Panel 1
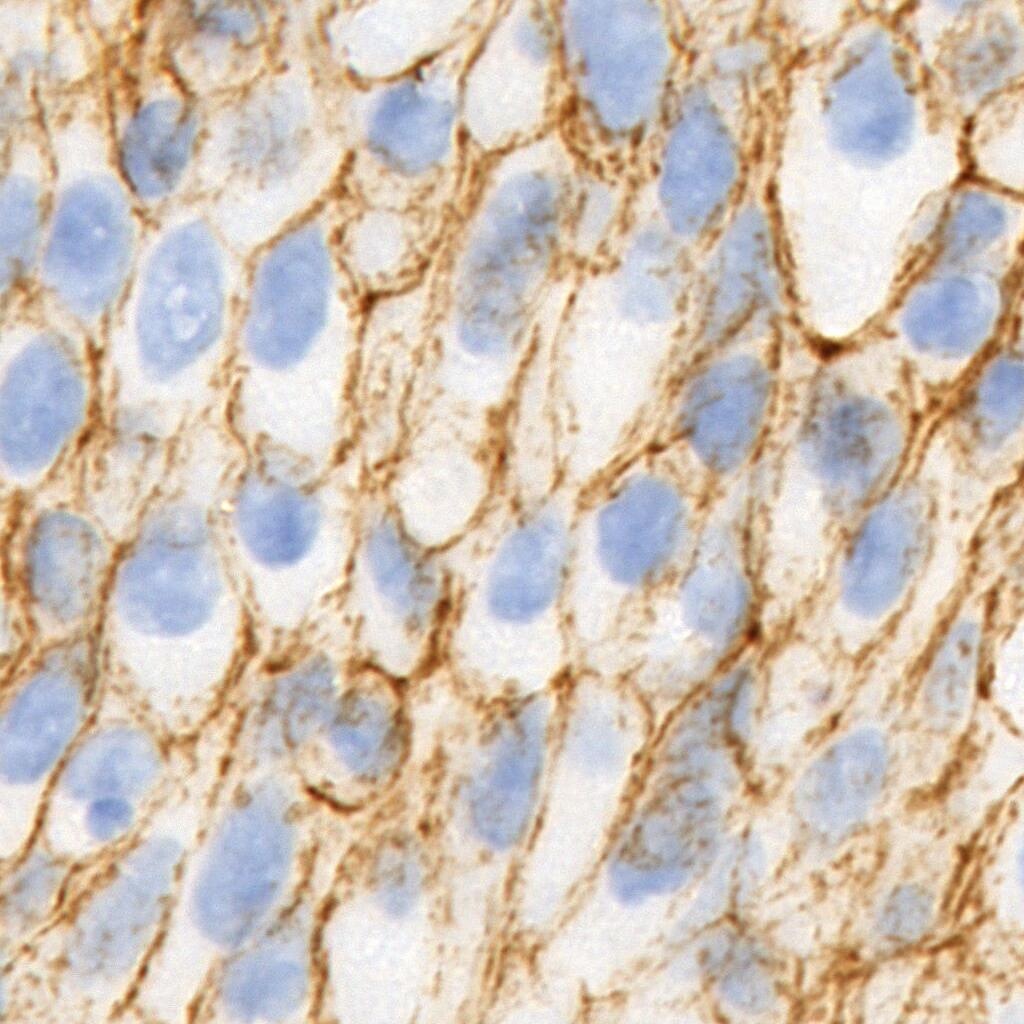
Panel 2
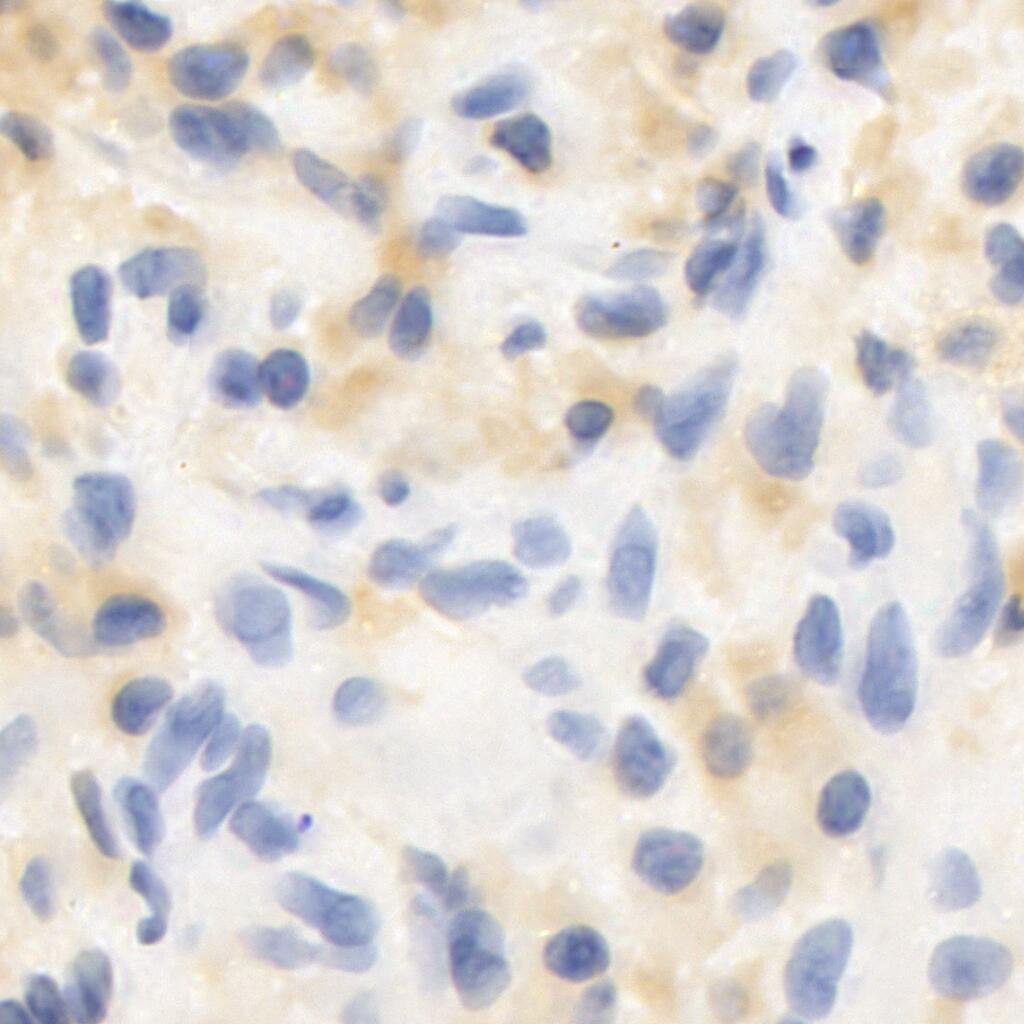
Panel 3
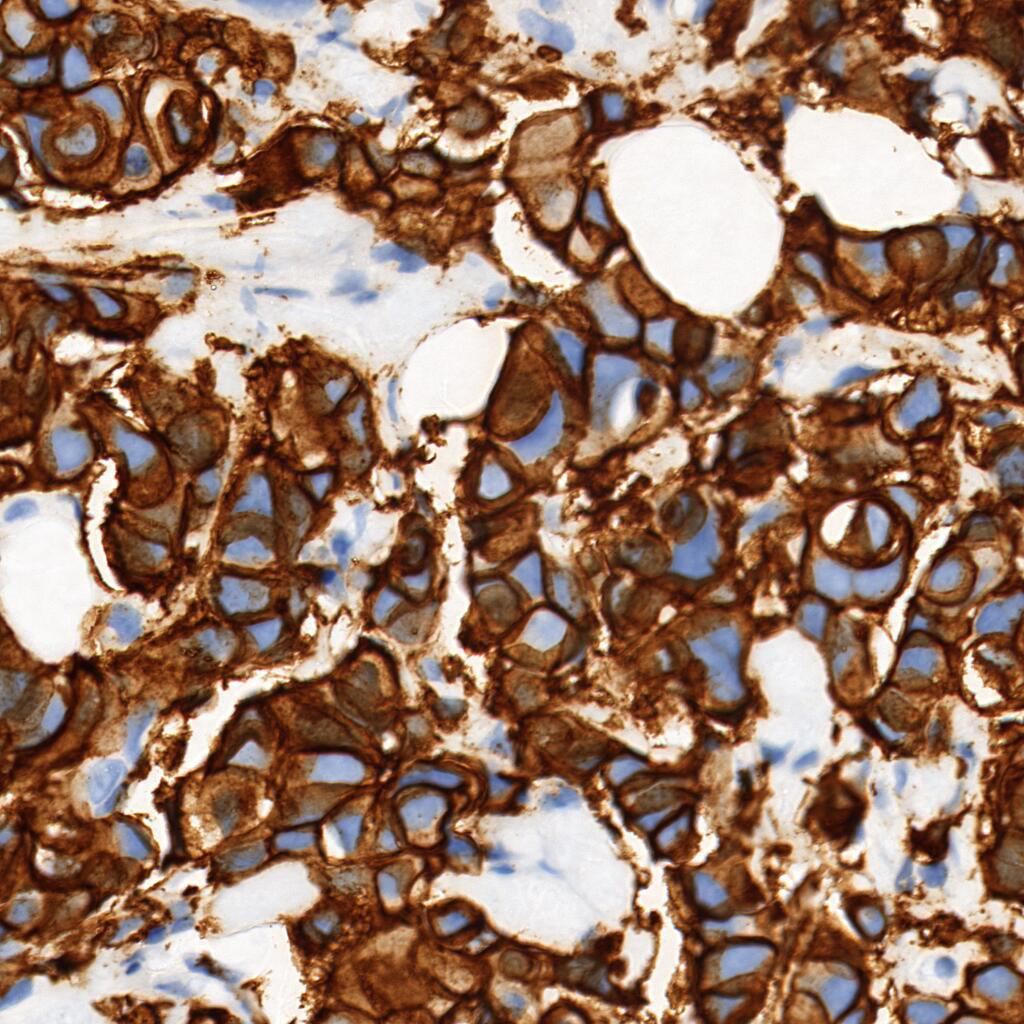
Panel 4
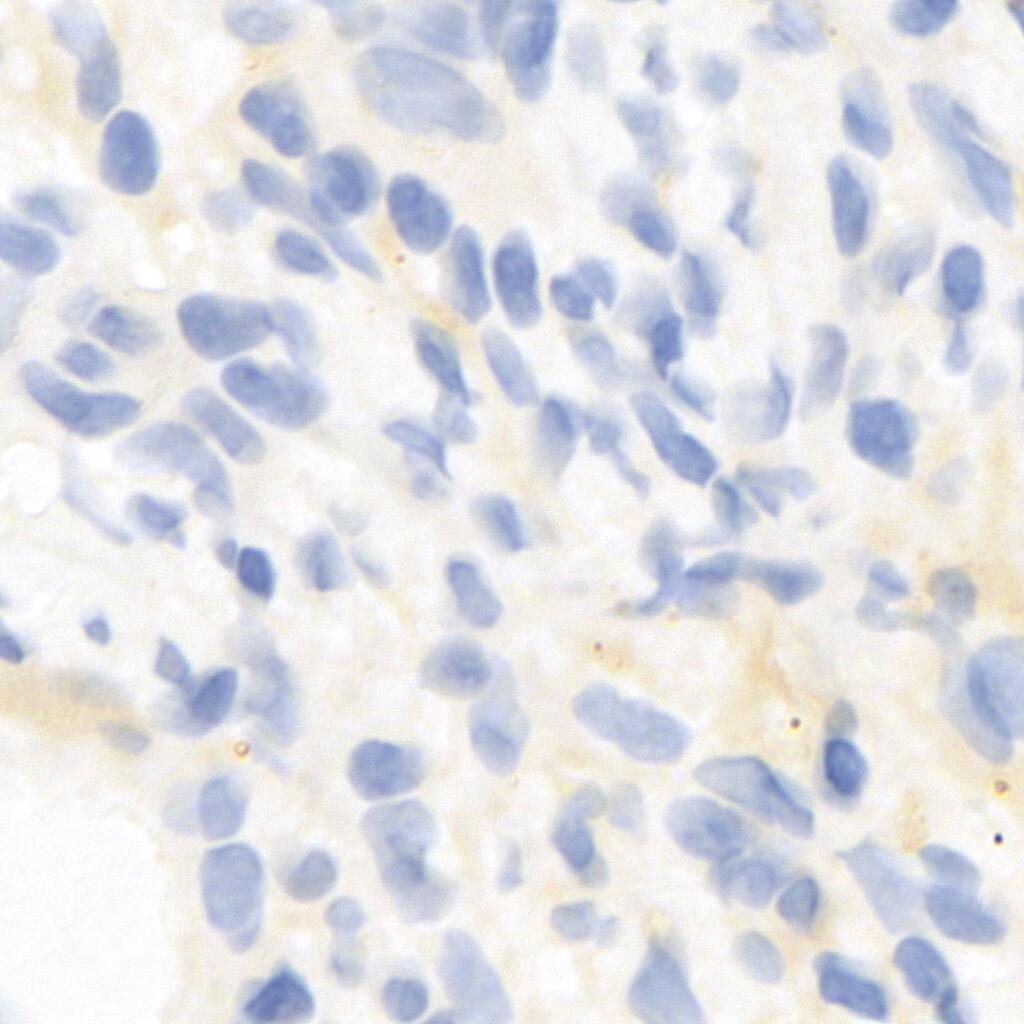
HER2 IHC of a breast tumor.
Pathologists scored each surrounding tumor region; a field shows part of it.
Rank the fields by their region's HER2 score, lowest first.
Panel 4 (0), Panel 2 (1+), Panel 1 (2+), Panel 3 (3+).
Panel 1: equivocal.
Panel 2: negative.
Panel 3: positive.
Panel 4: negative.